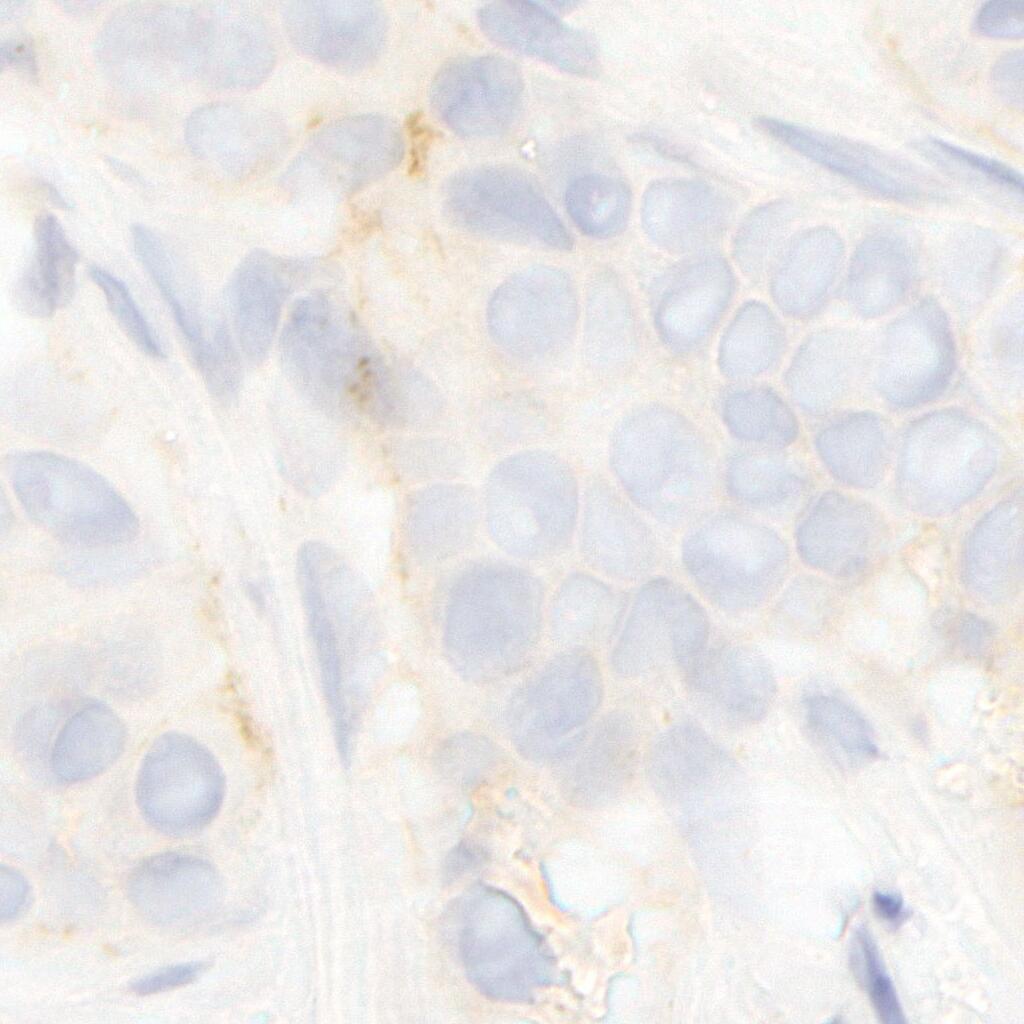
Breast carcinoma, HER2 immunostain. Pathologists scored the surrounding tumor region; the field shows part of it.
IHC score of the tumor region: 0
Interpretation: negative